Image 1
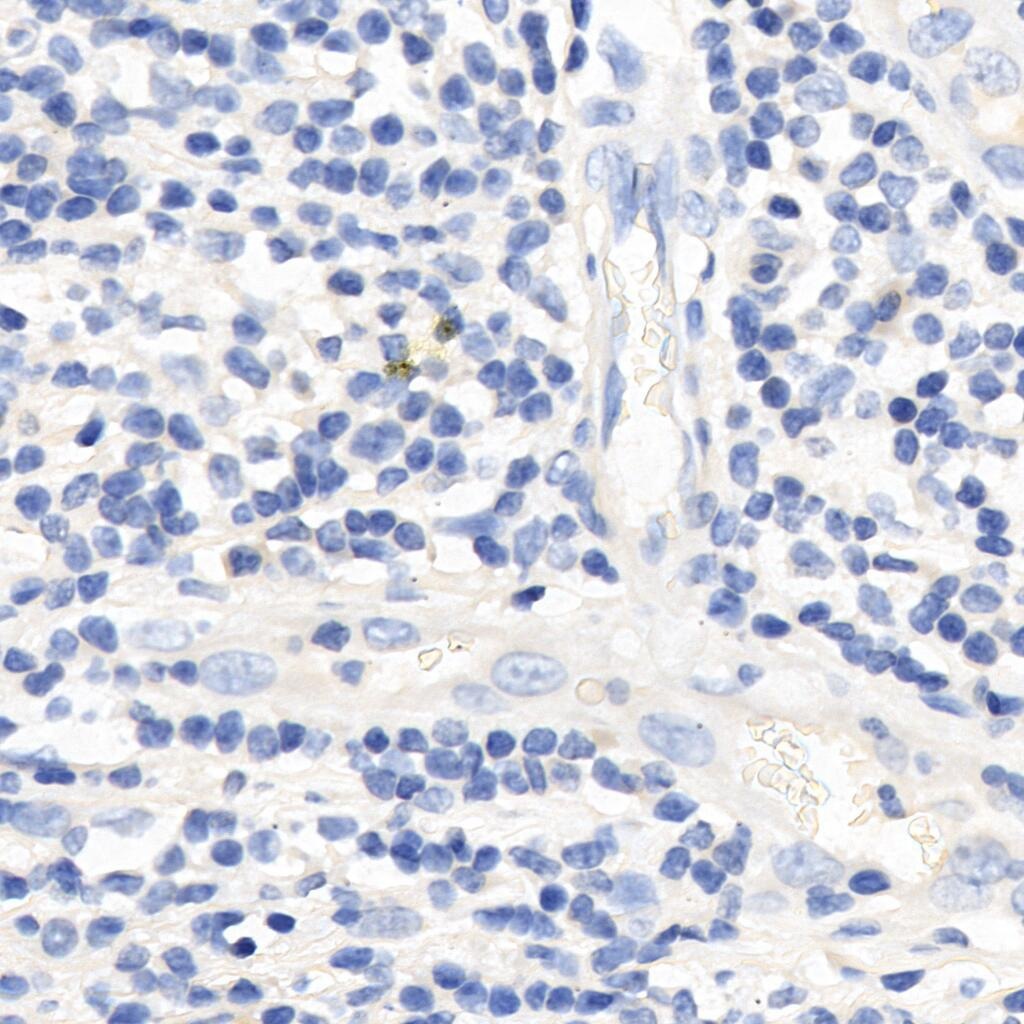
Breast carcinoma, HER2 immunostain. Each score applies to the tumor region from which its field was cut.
IHC score of the tumor region: 0
Interpretation: negative
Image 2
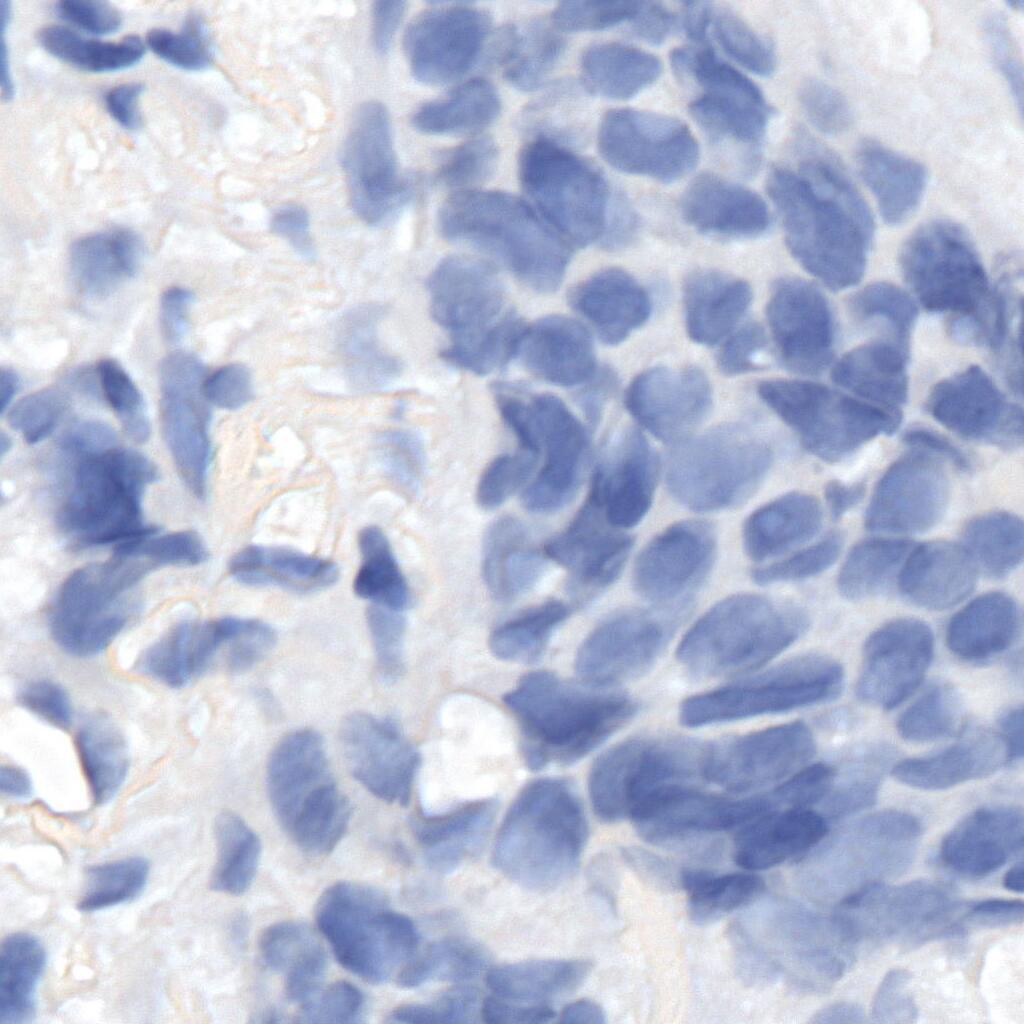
IHC score of the tumor region: 0
Interpretation: negative
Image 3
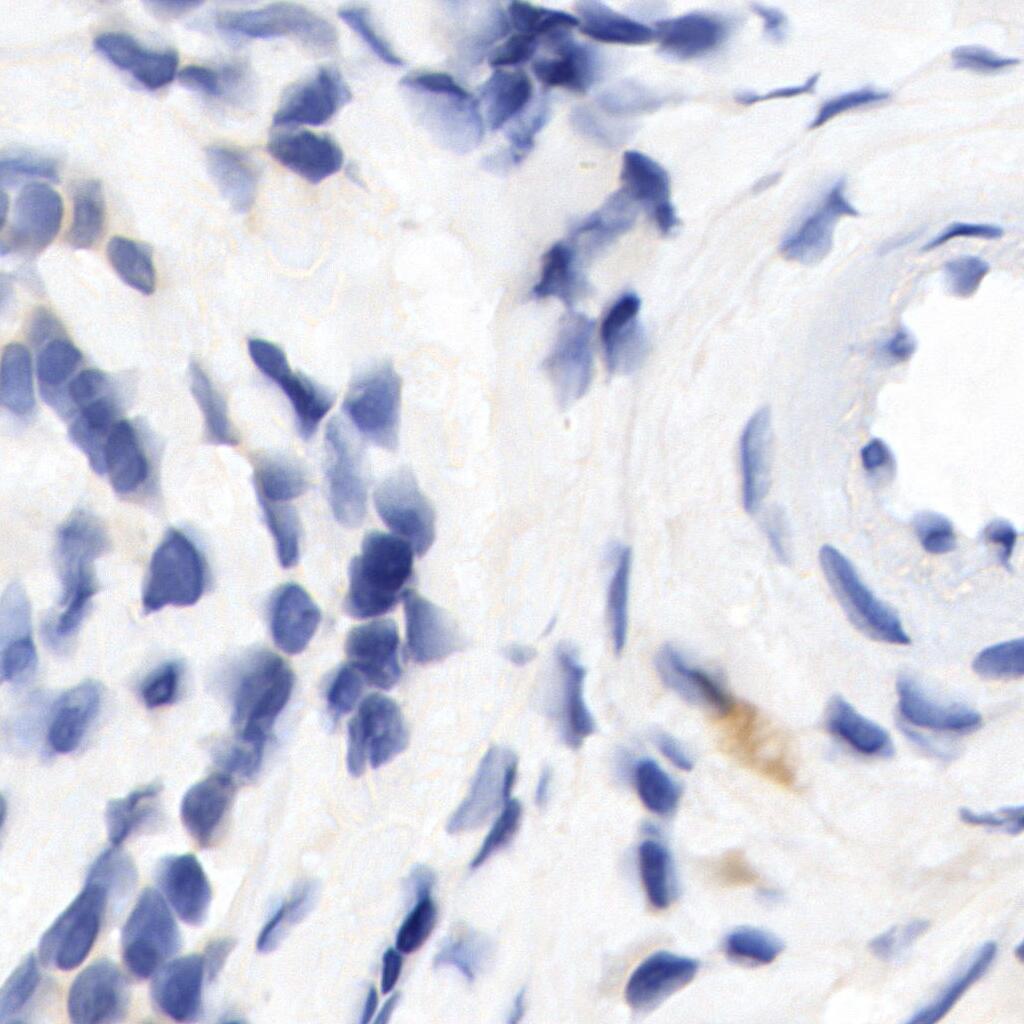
IHC score of the tumor region: 0
Interpretation: negative
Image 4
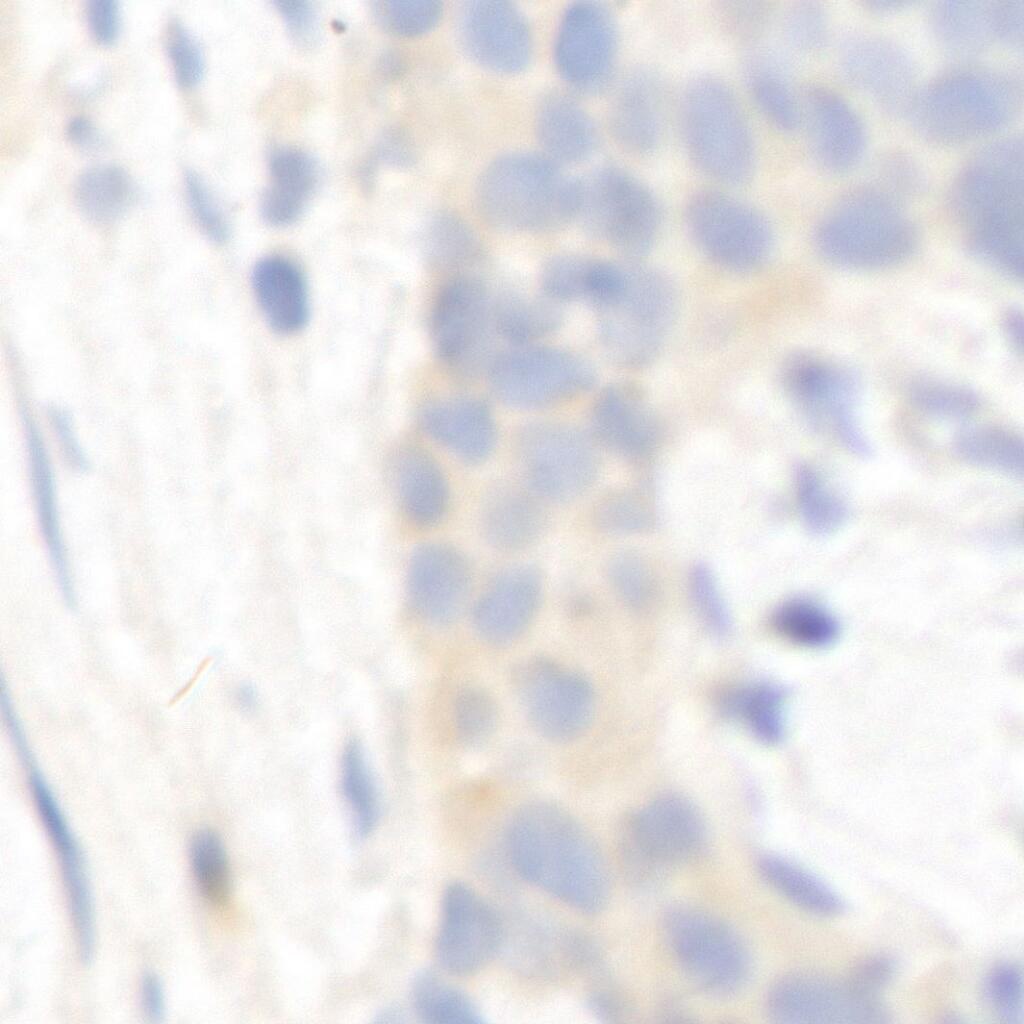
HER2 score of the region: 0
Interpretation: negative